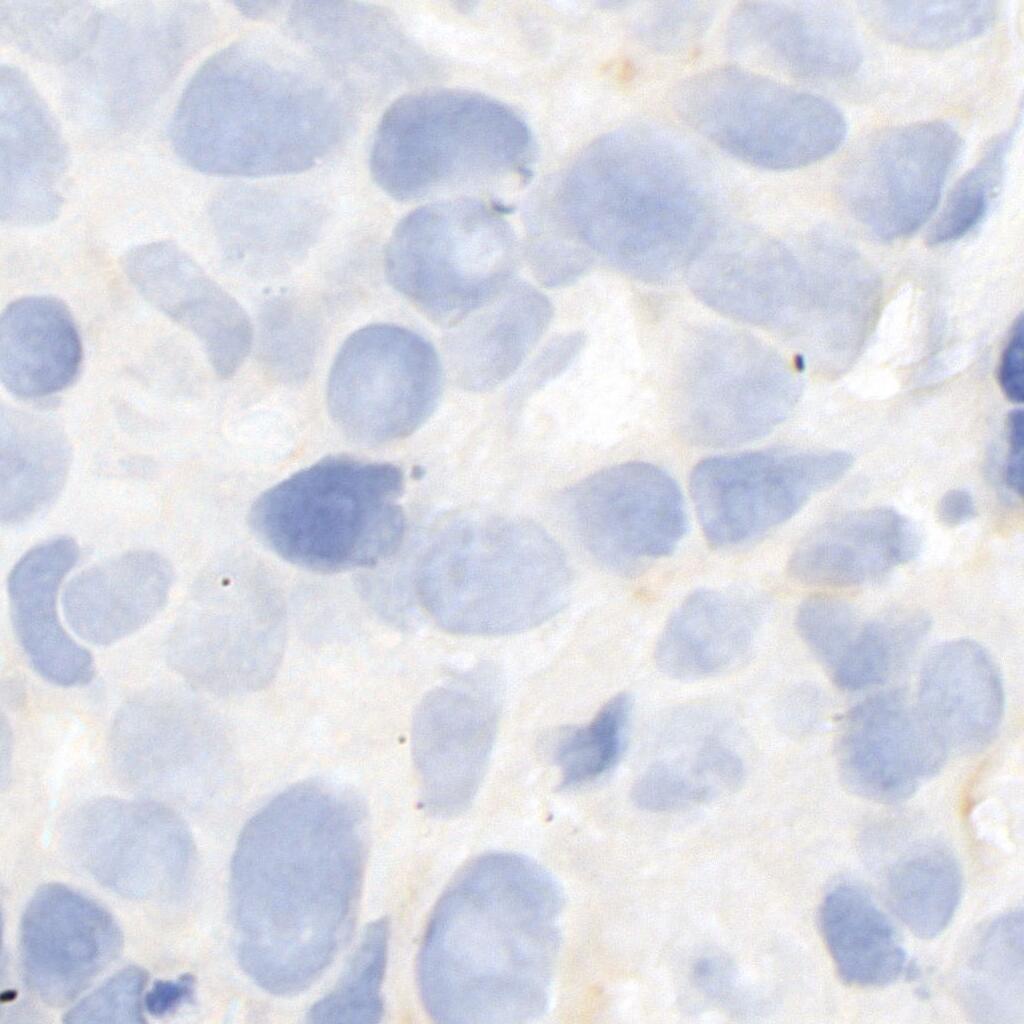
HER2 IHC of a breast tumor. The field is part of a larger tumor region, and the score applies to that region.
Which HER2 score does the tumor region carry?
IHC score of the tumor region: 0, negative.